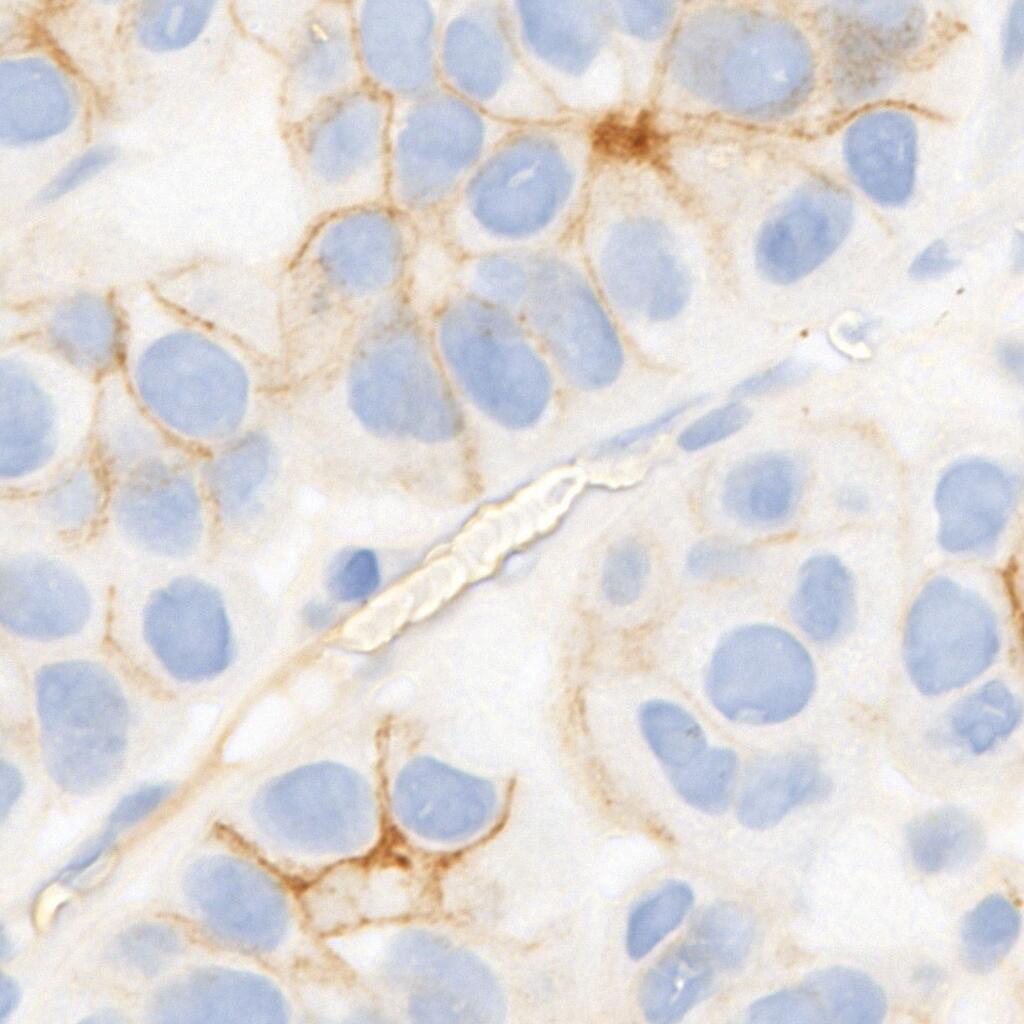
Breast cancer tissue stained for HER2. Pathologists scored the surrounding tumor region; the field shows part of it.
{"region_her2_ihc_score": "1+", "interpretation": "negative"}